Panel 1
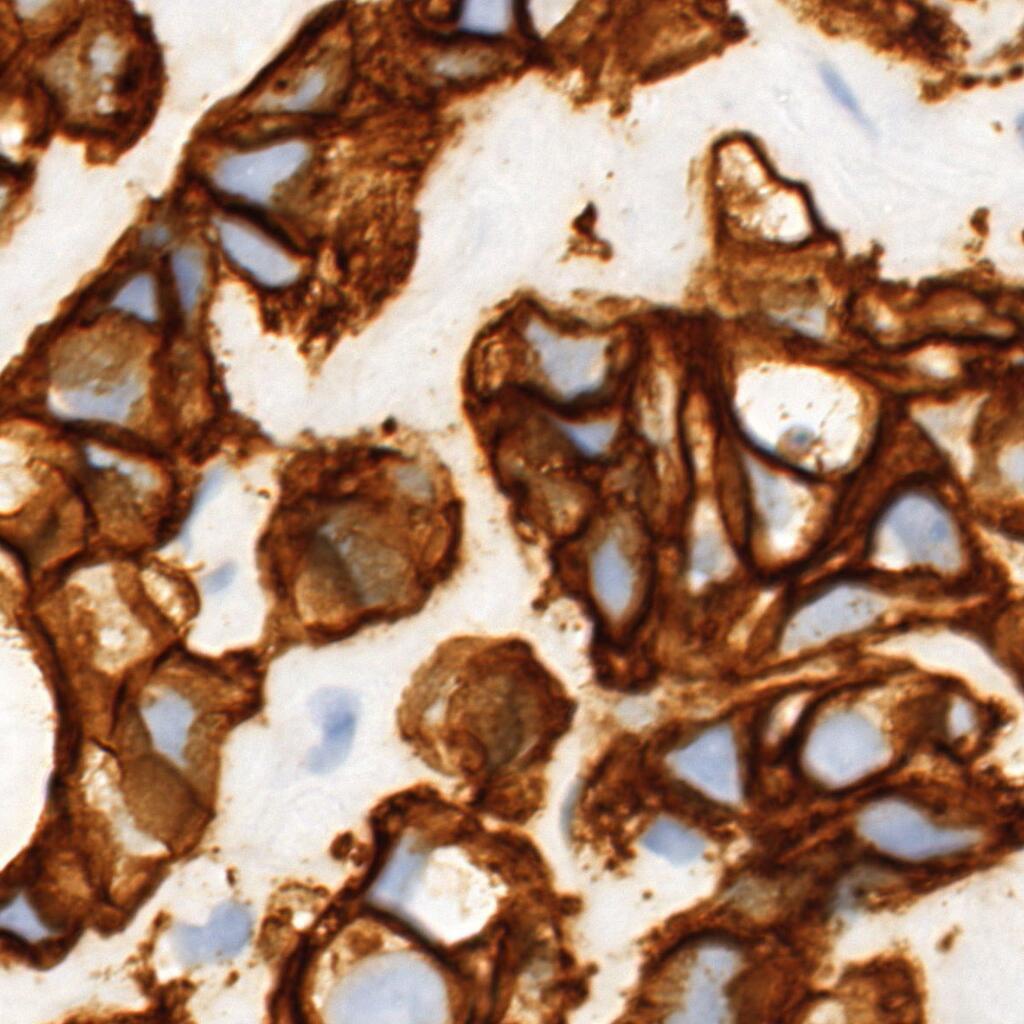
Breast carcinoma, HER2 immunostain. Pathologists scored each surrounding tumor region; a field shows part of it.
{"region_her2_ihc_score": "3+", "interpretation": "positive"}
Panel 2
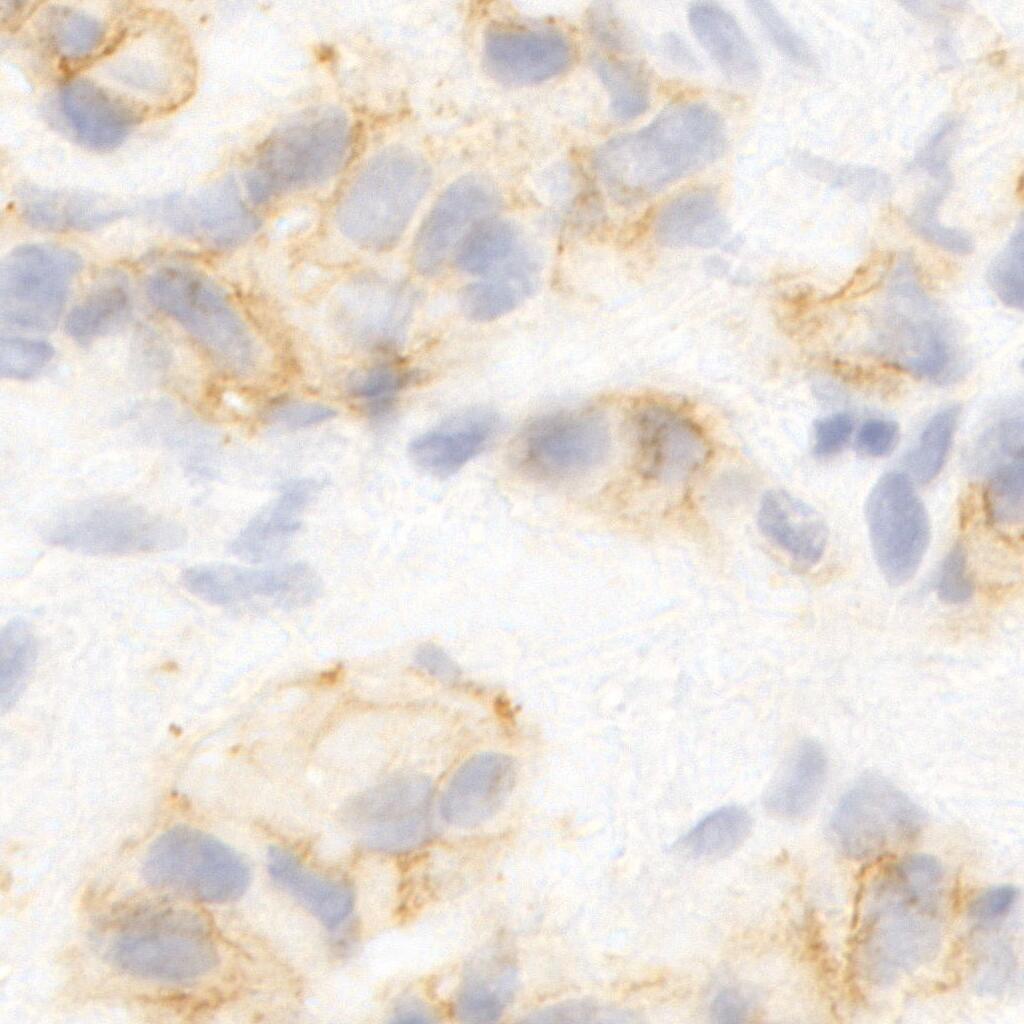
{"region_her2_ihc_score": "1+", "interpretation": "negative"}
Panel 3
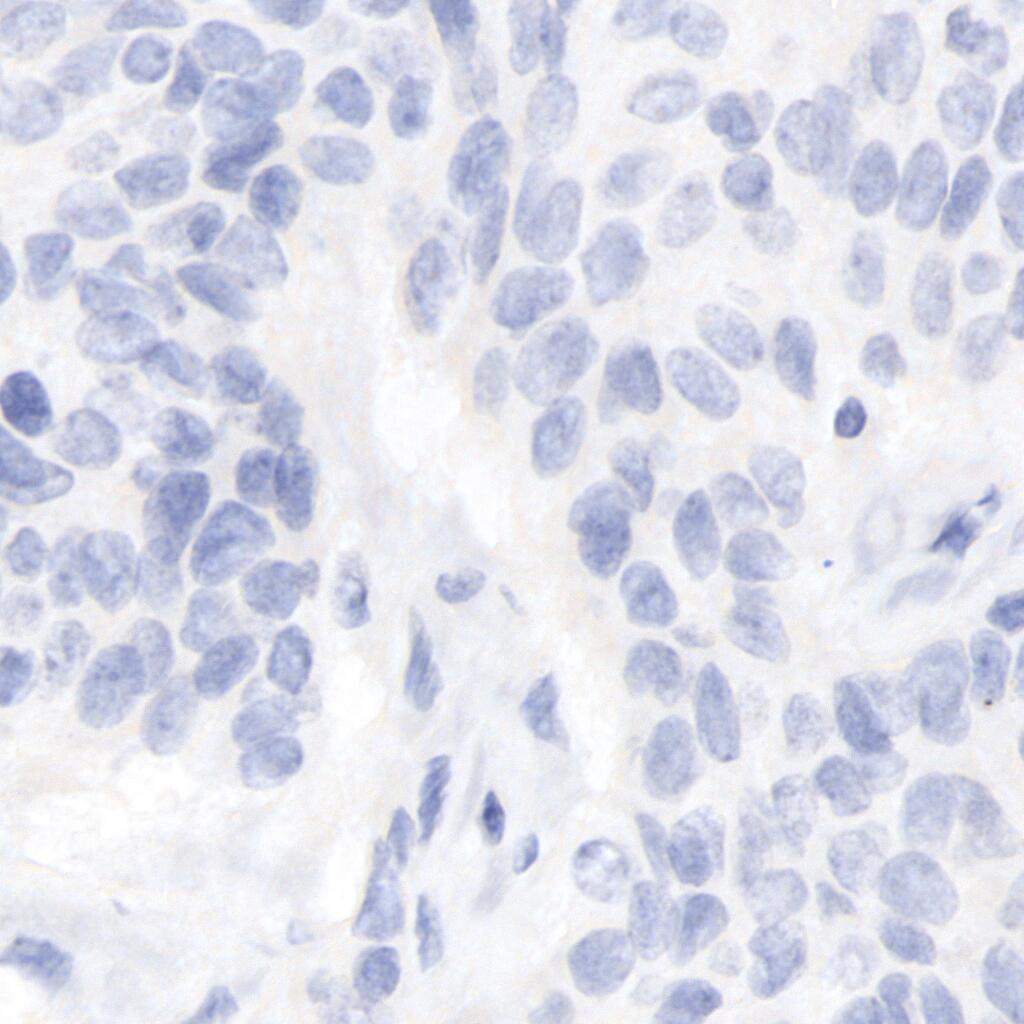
{"region_her2_score": "0", "interpretation": "negative"}
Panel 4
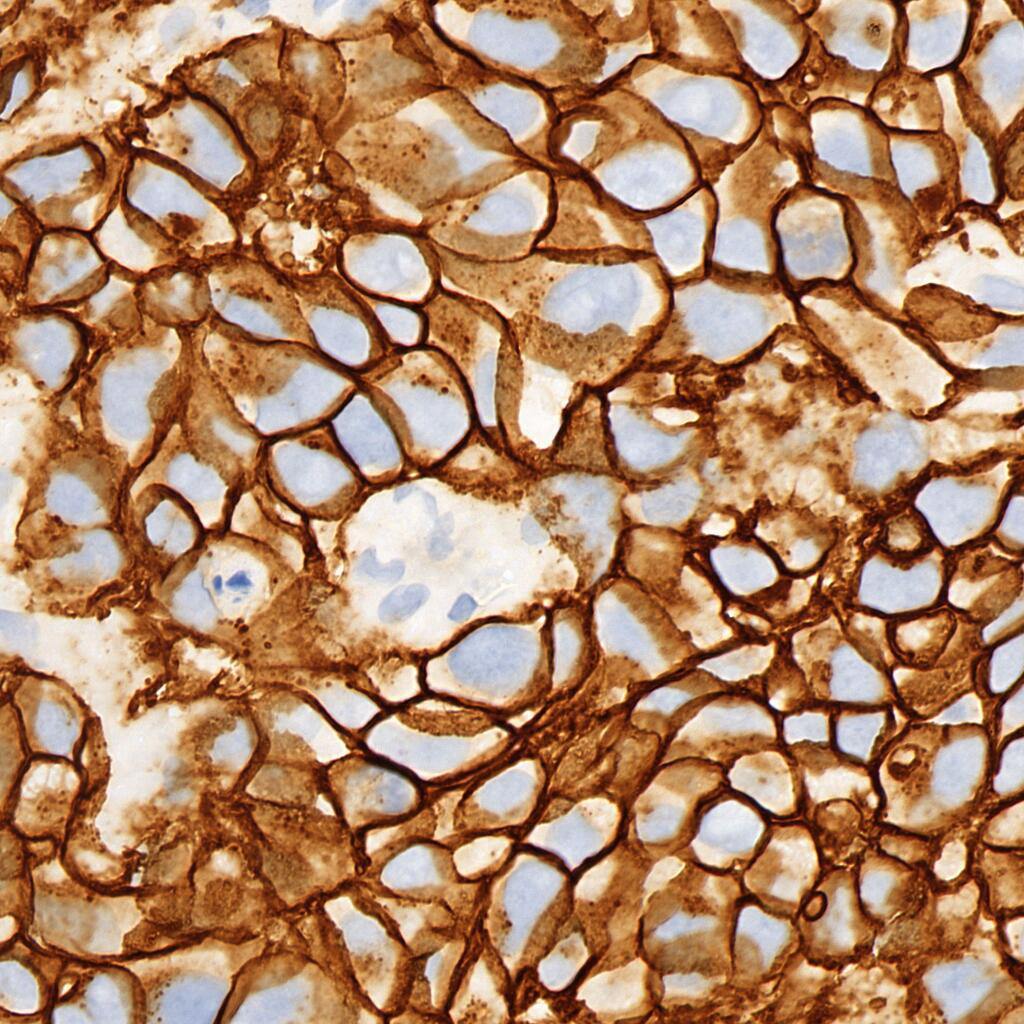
{"region_her2_ihc_score": "3+", "interpretation": "positive"}